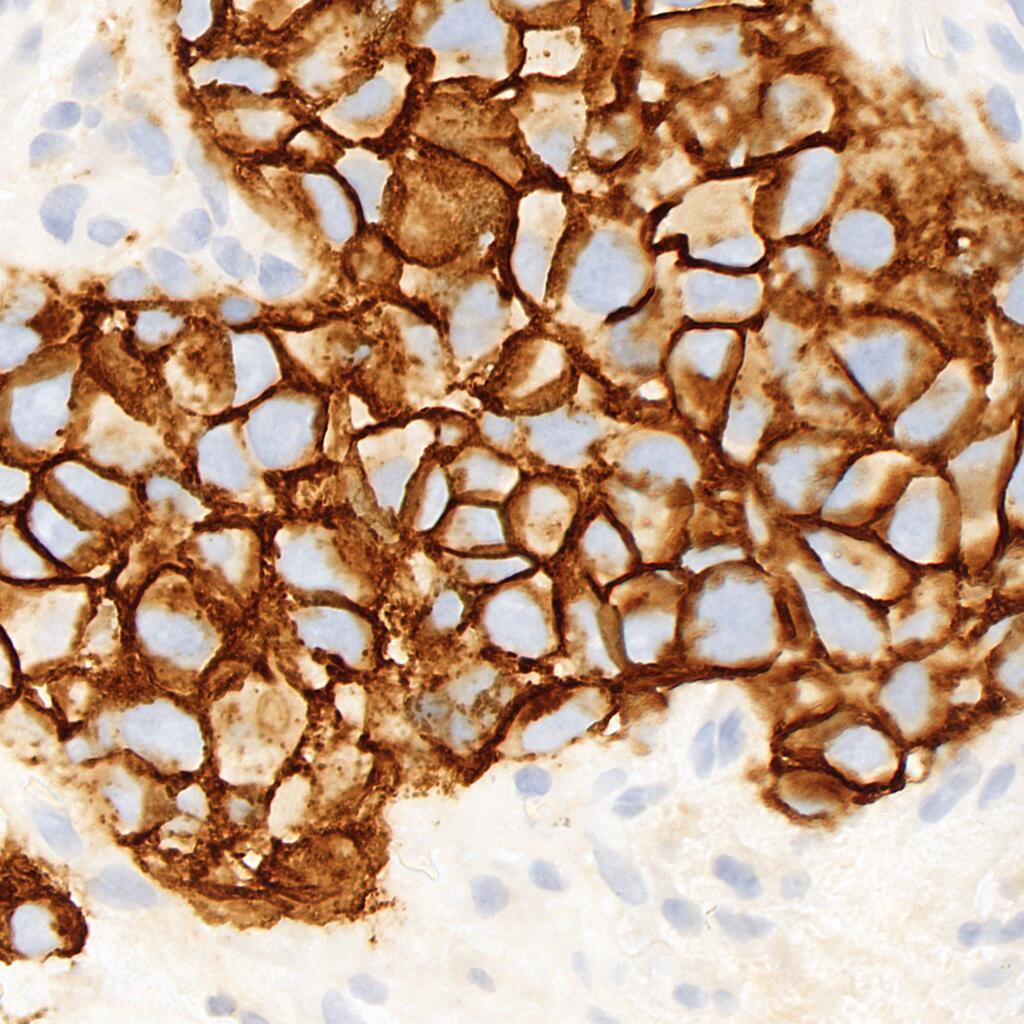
HER2 immunohistochemistry of breast cancer at high magnification.
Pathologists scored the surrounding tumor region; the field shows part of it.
The region is positive for HER2 by immunohistochemistry (score 3+).